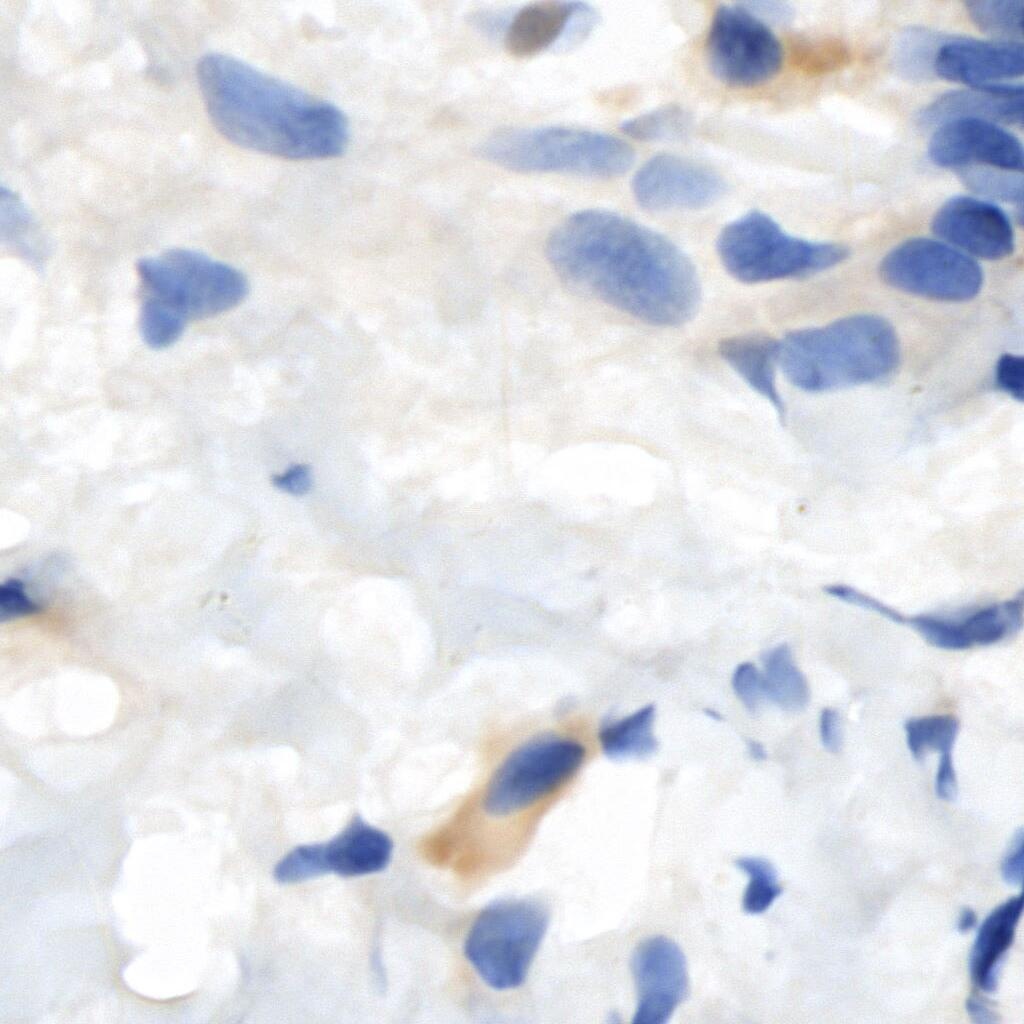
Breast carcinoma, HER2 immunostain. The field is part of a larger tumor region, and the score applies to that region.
The region scores 0, which is negative.